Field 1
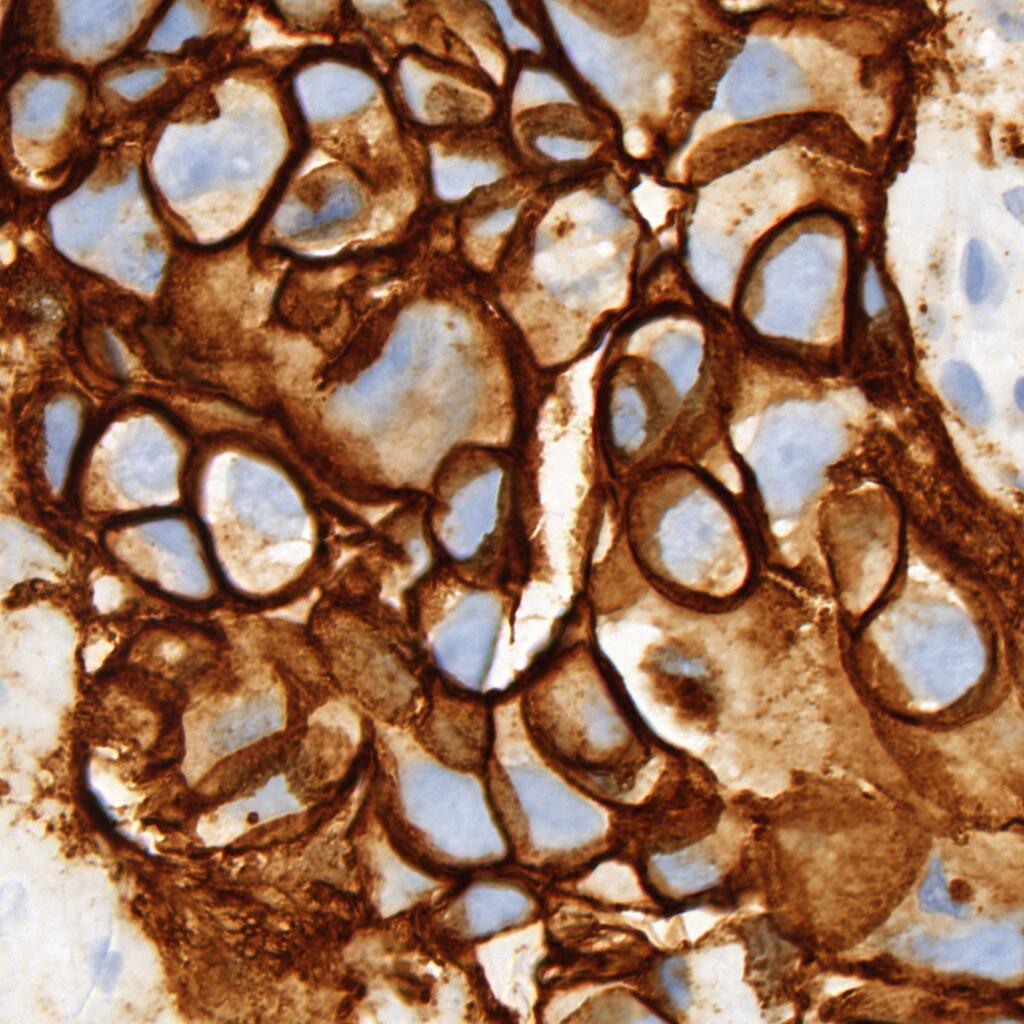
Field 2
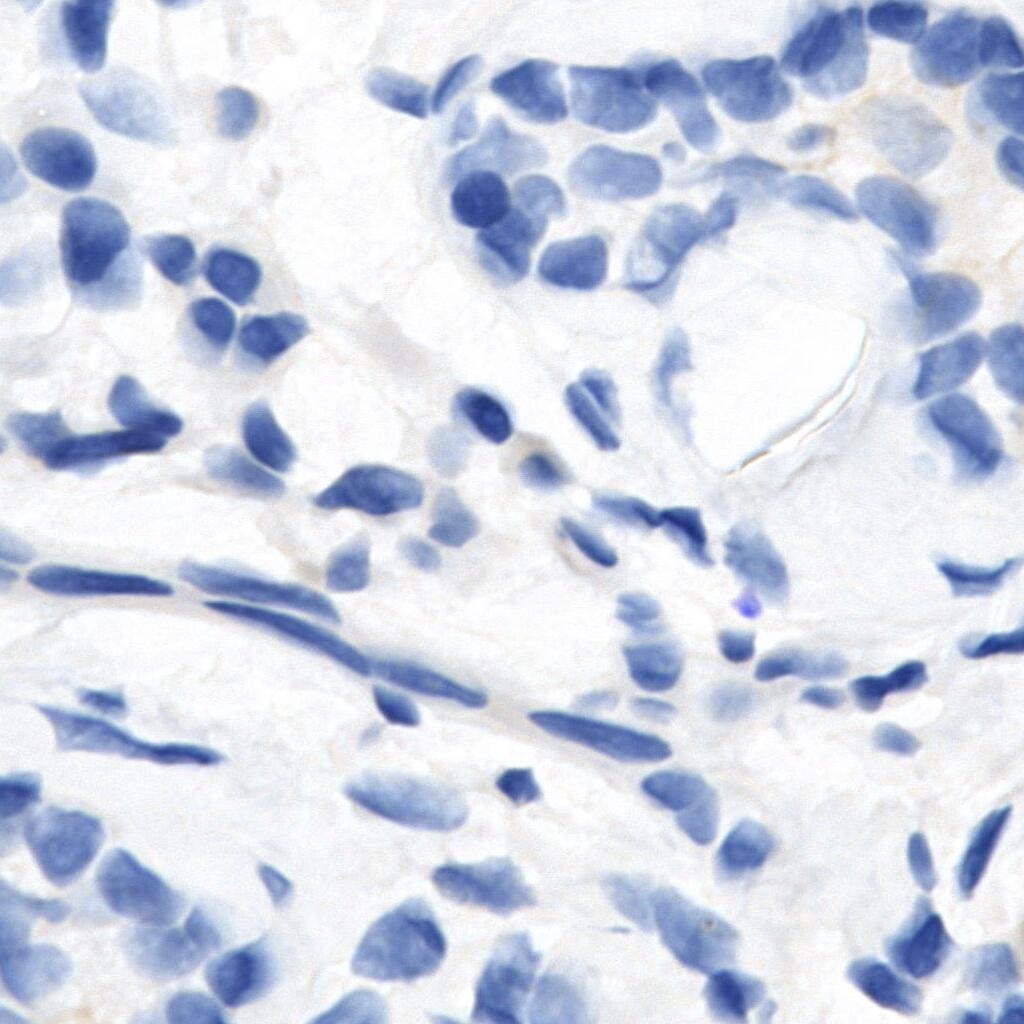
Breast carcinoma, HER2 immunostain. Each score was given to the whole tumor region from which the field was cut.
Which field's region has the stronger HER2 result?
The region of Field 1 (3+) scores higher than the region of Field 2 (0).
Field 1: positive.
Field 2: negative.